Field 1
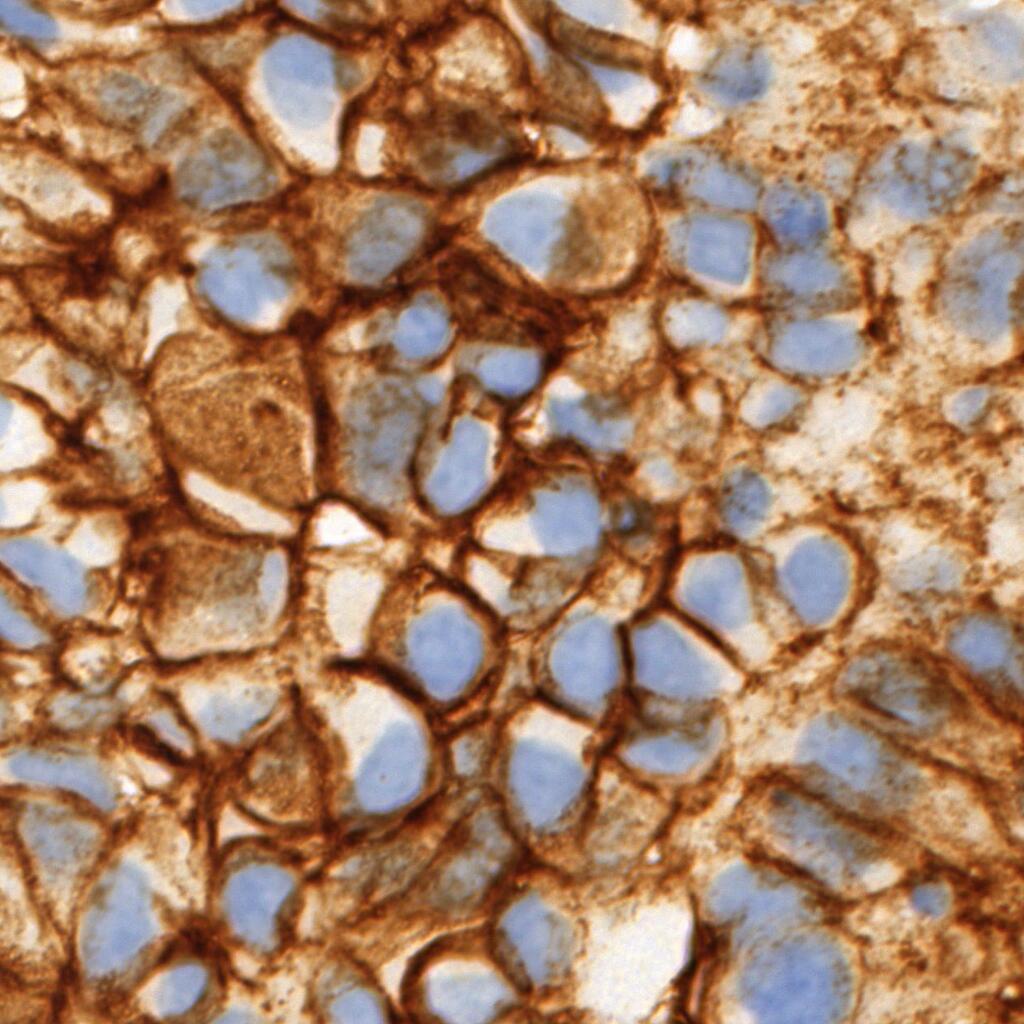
Breast carcinoma, HER2 immunostain.
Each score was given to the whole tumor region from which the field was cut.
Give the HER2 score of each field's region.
HER2 score of the region: 3+, positive.
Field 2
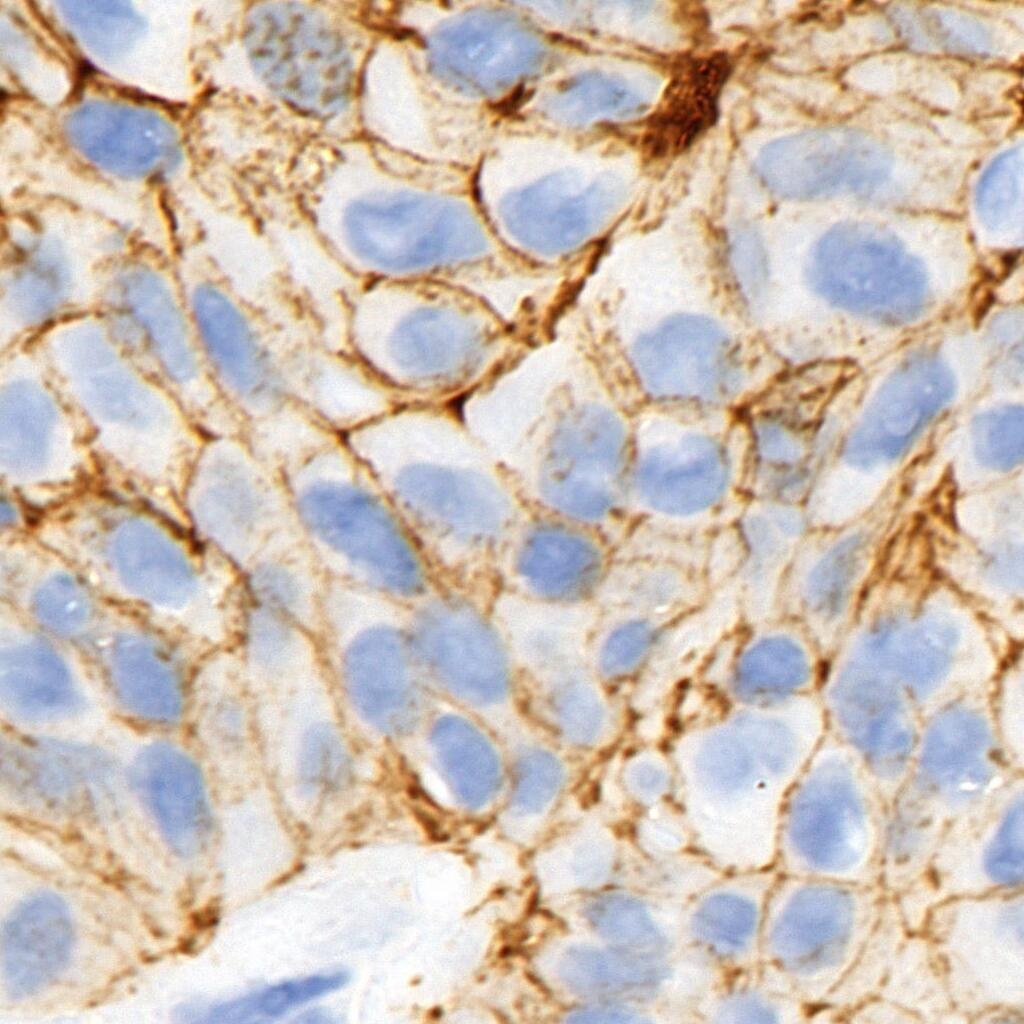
The region scores 2+, which is equivocal.